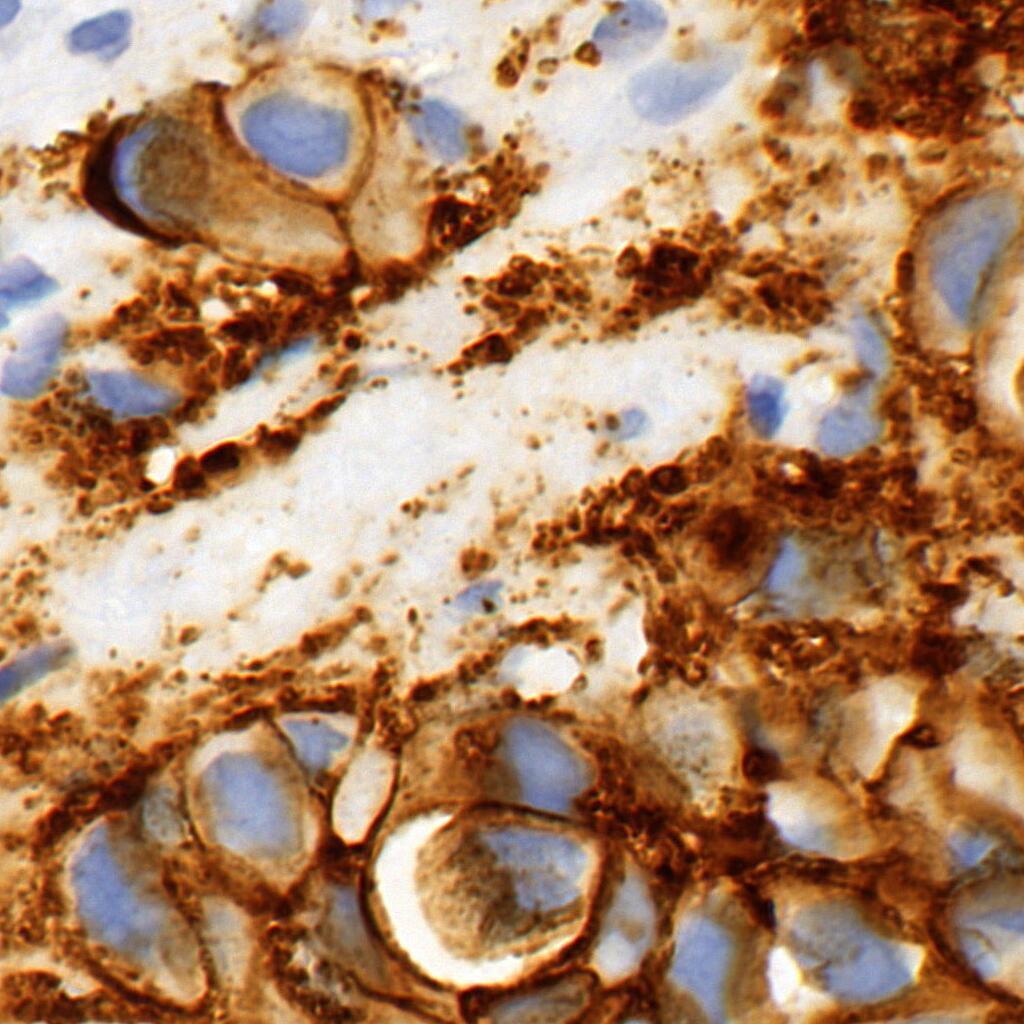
Breast carcinoma, HER2 immunostain.
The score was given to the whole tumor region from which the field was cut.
HER2 score of the region: 3+ (positive).